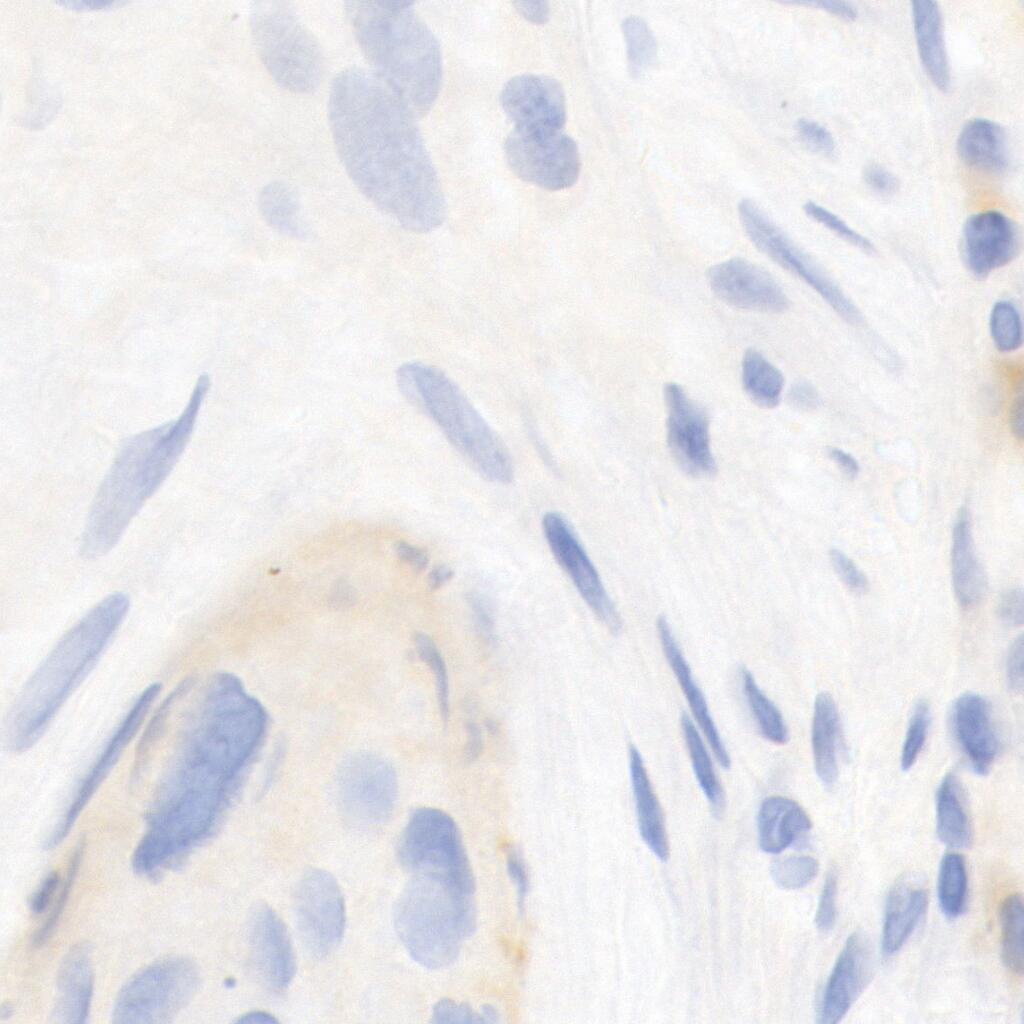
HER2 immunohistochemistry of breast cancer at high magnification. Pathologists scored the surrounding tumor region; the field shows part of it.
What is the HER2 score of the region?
HER2 score of the region: 0 (negative). A patient's HER2 score is read over the whole tumor, not one field.